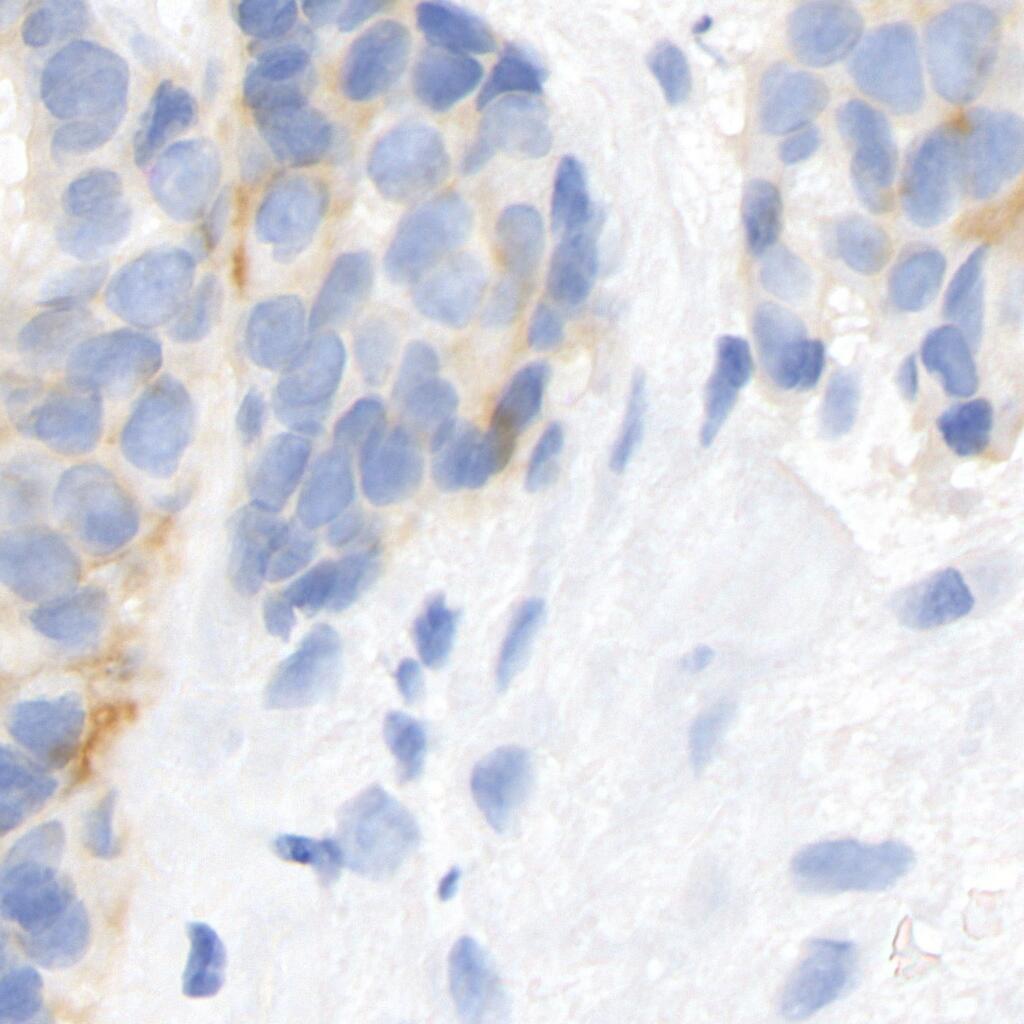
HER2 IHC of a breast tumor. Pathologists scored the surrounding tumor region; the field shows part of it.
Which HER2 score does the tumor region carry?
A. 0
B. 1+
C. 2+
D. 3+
B. 1+